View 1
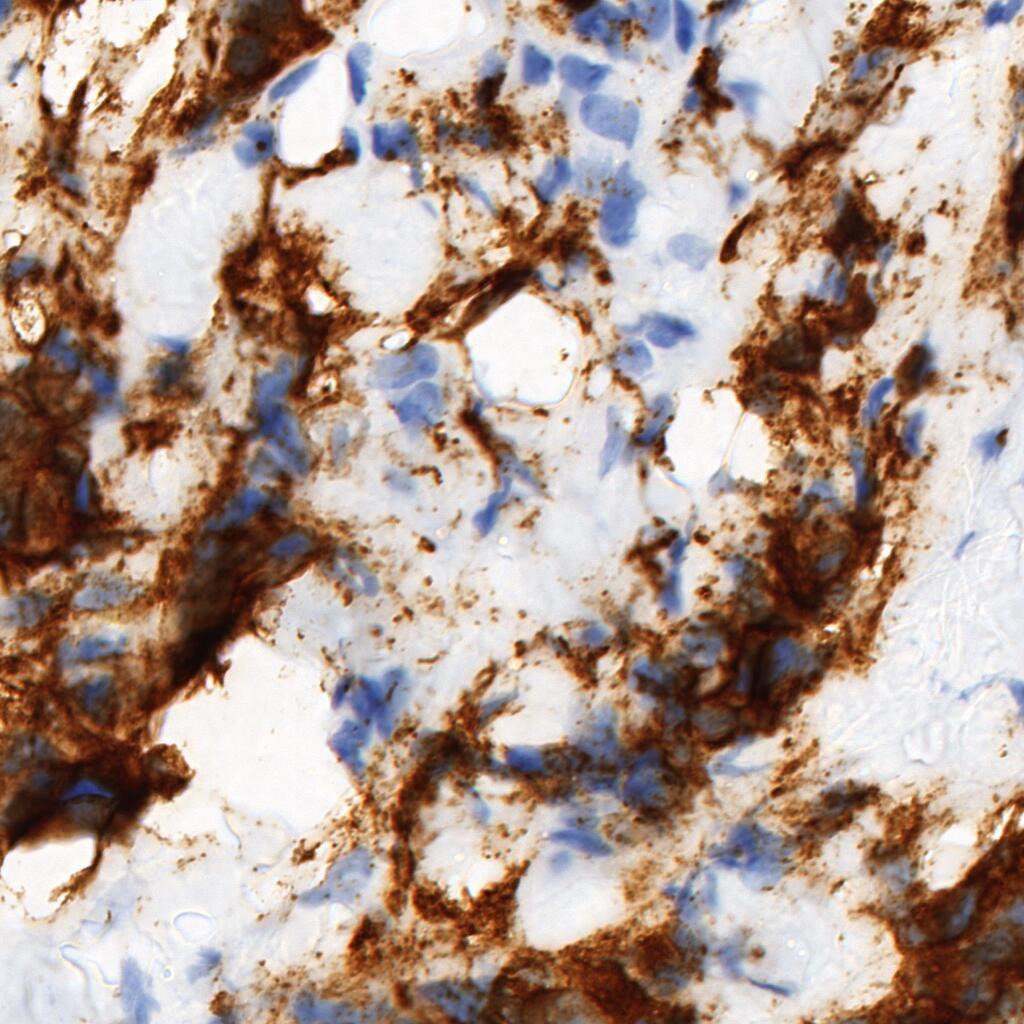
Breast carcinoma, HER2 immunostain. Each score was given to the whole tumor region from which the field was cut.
The region scores 3+, a score defined as intense, complete circumferential membrane staining in over 10% of tumor cells. The result is positive.
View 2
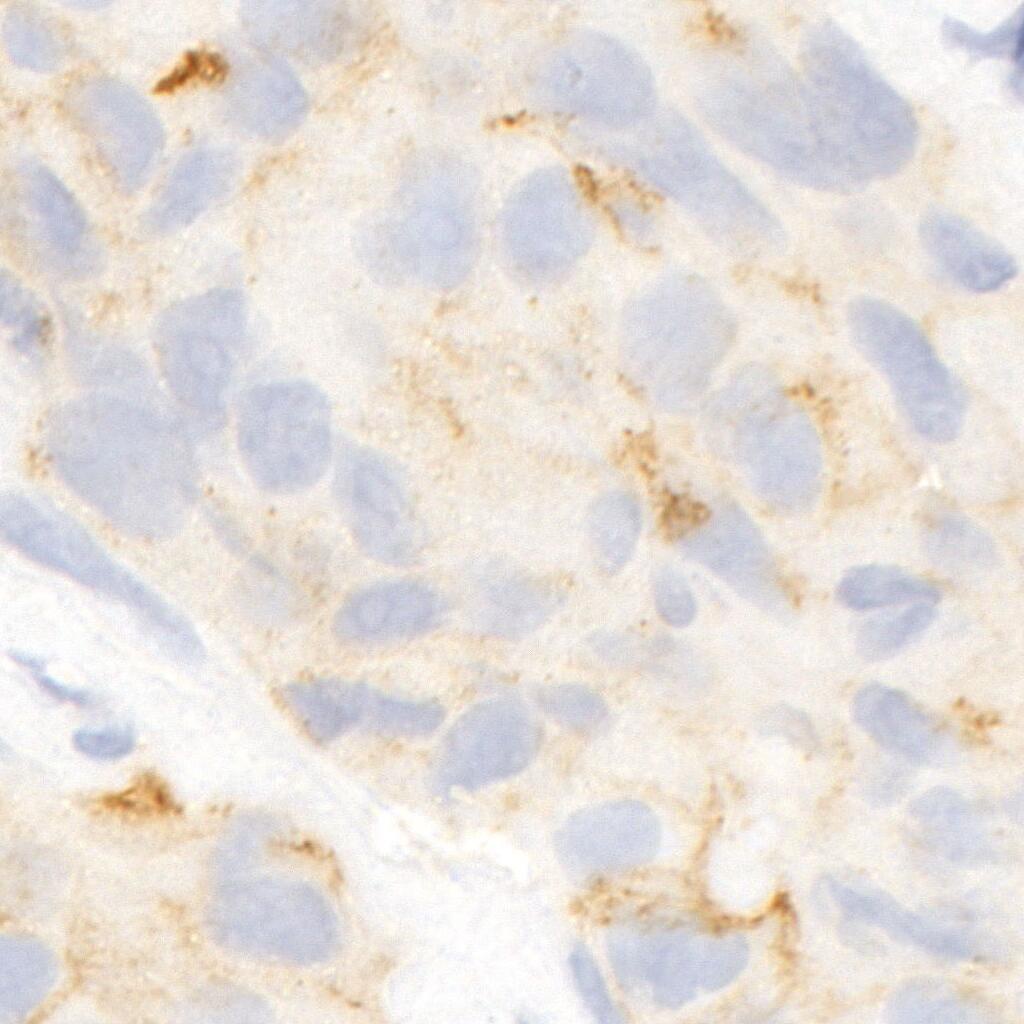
HER2 score of the region: 1+ (negative).